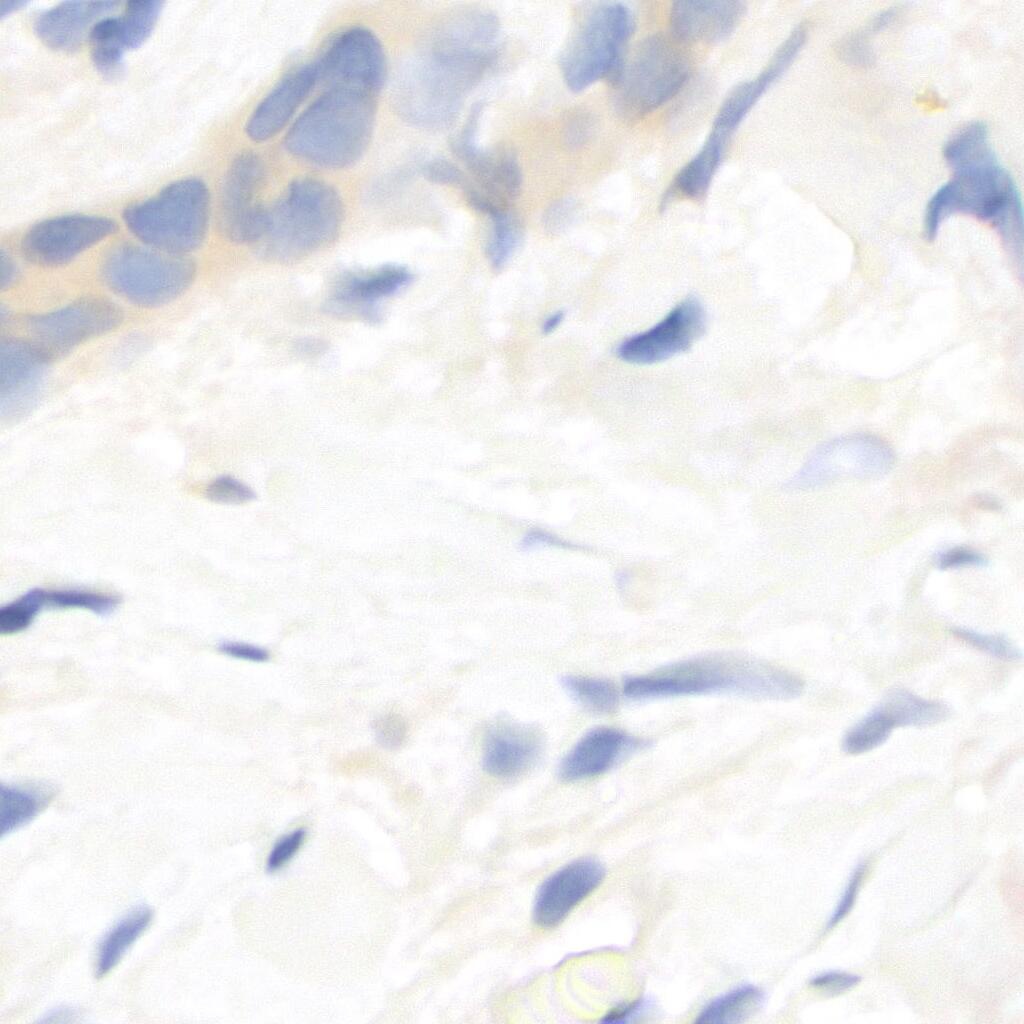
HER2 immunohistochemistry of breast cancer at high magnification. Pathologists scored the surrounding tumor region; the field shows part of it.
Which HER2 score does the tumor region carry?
The region scores 0, which is negative.